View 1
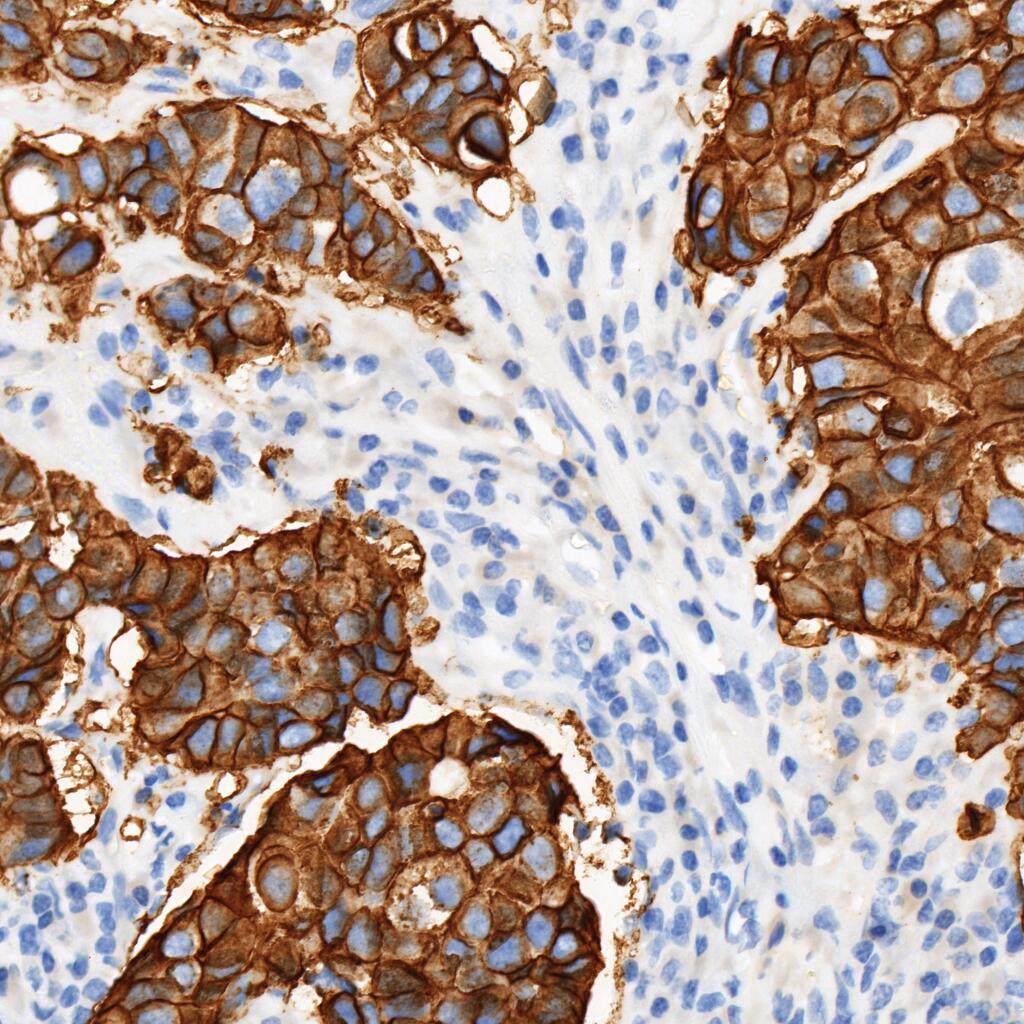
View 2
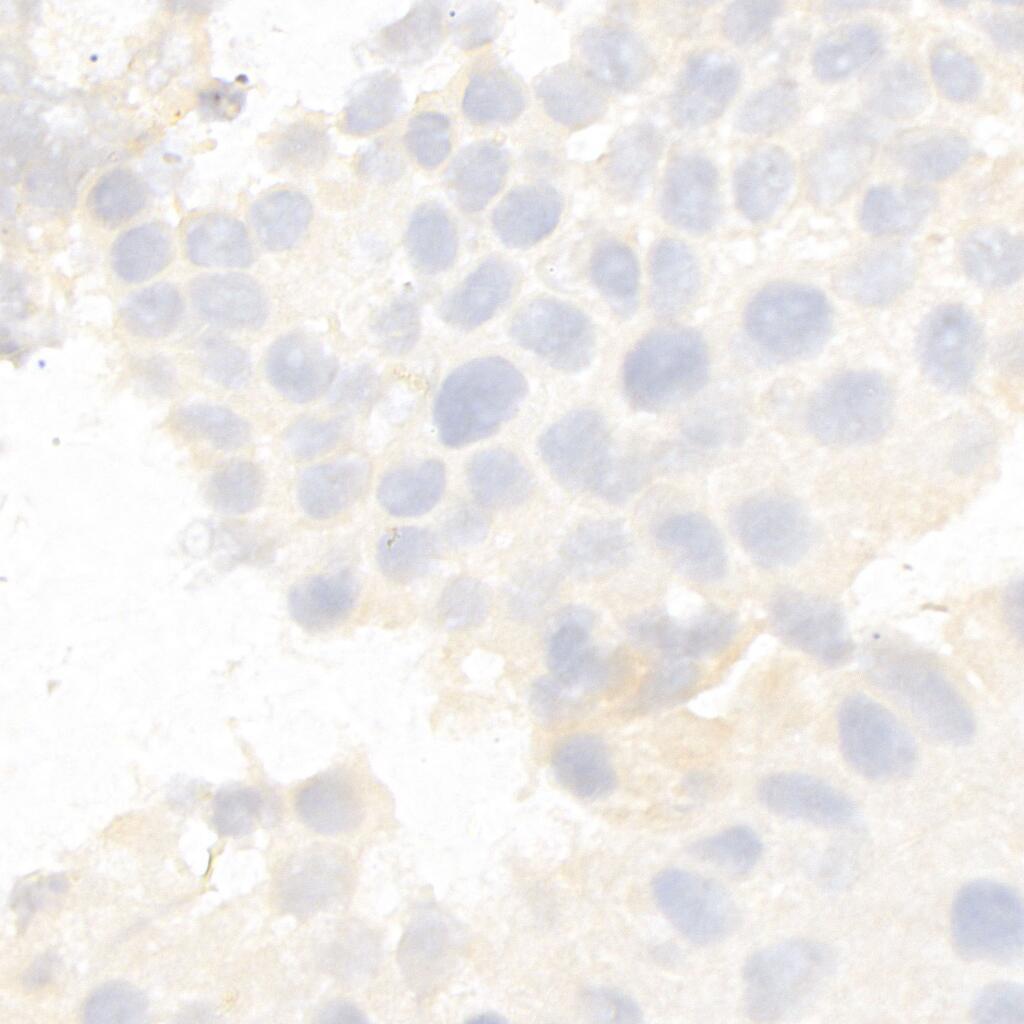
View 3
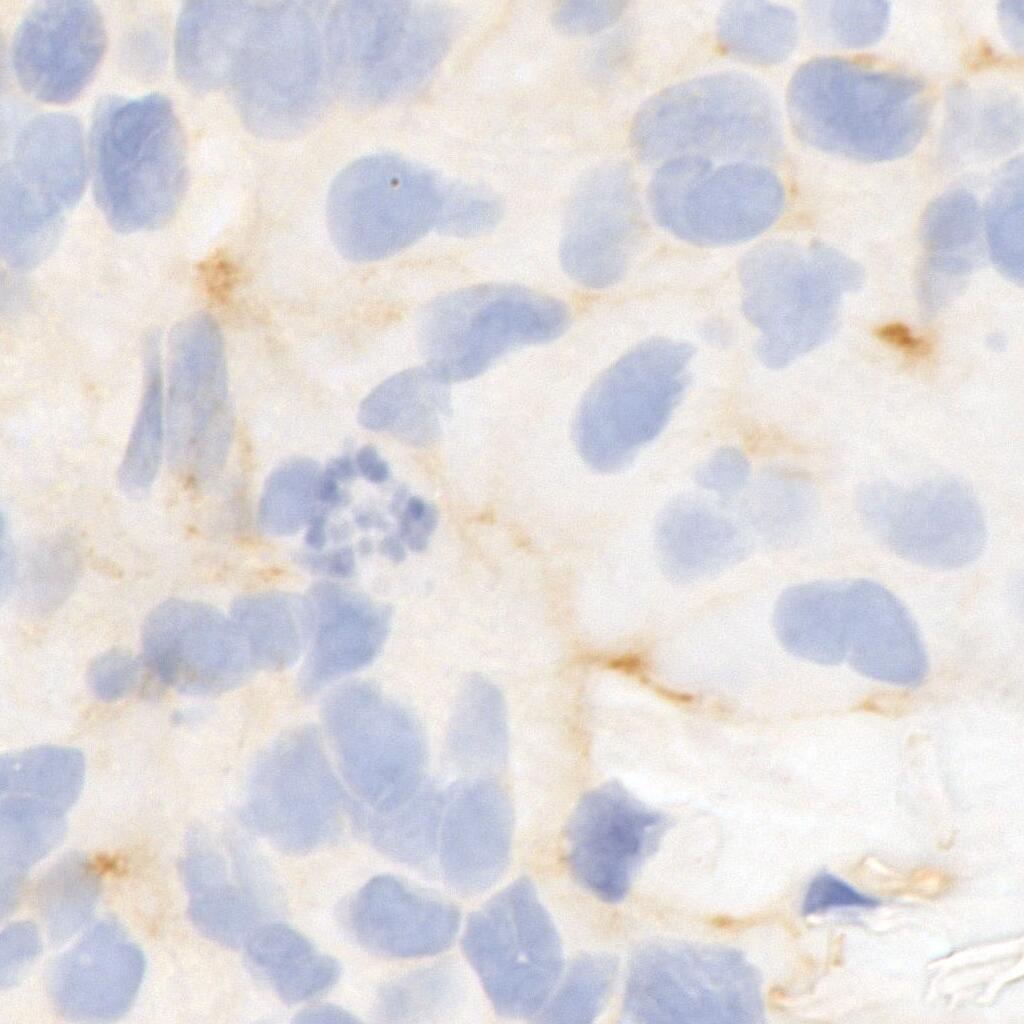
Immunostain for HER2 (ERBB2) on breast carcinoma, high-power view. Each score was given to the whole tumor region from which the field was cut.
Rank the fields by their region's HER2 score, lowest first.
View 2 (0), View 3 (1+), View 1 (3+).
View 1: positive.
View 2: negative.
View 3: negative.